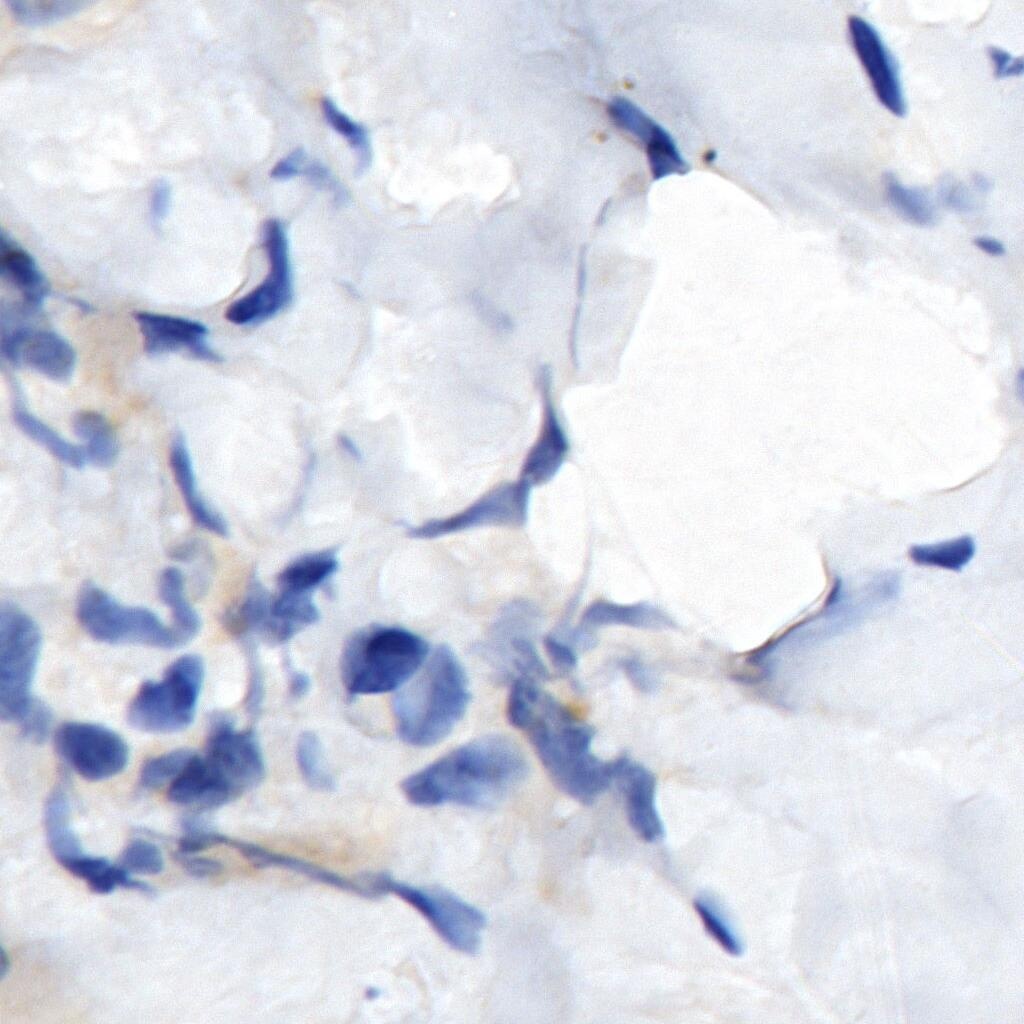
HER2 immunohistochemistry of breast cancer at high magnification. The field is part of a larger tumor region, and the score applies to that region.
HER2 score of the region: 0 (negative).